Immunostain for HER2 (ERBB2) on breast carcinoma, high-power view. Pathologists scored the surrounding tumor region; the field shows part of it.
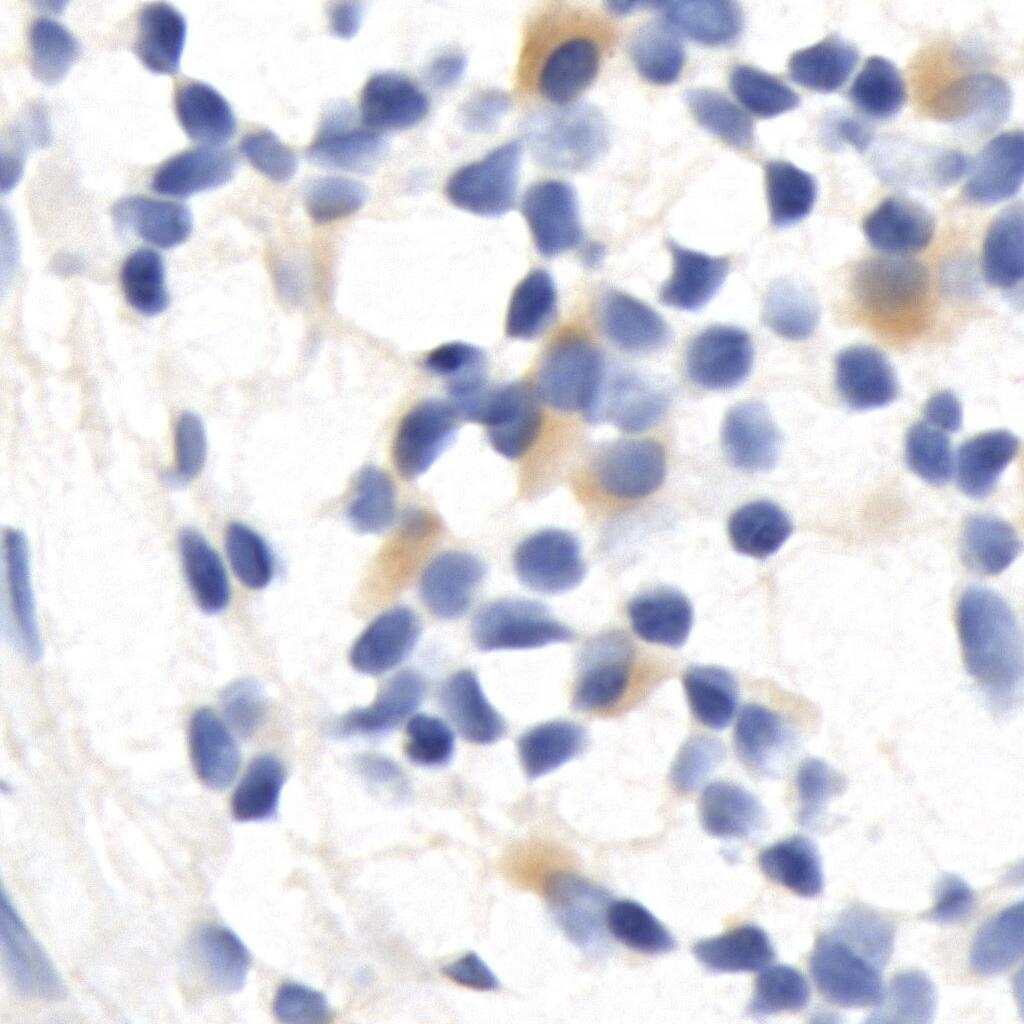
{"region_her2_score": "0", "interpretation": "negative"}